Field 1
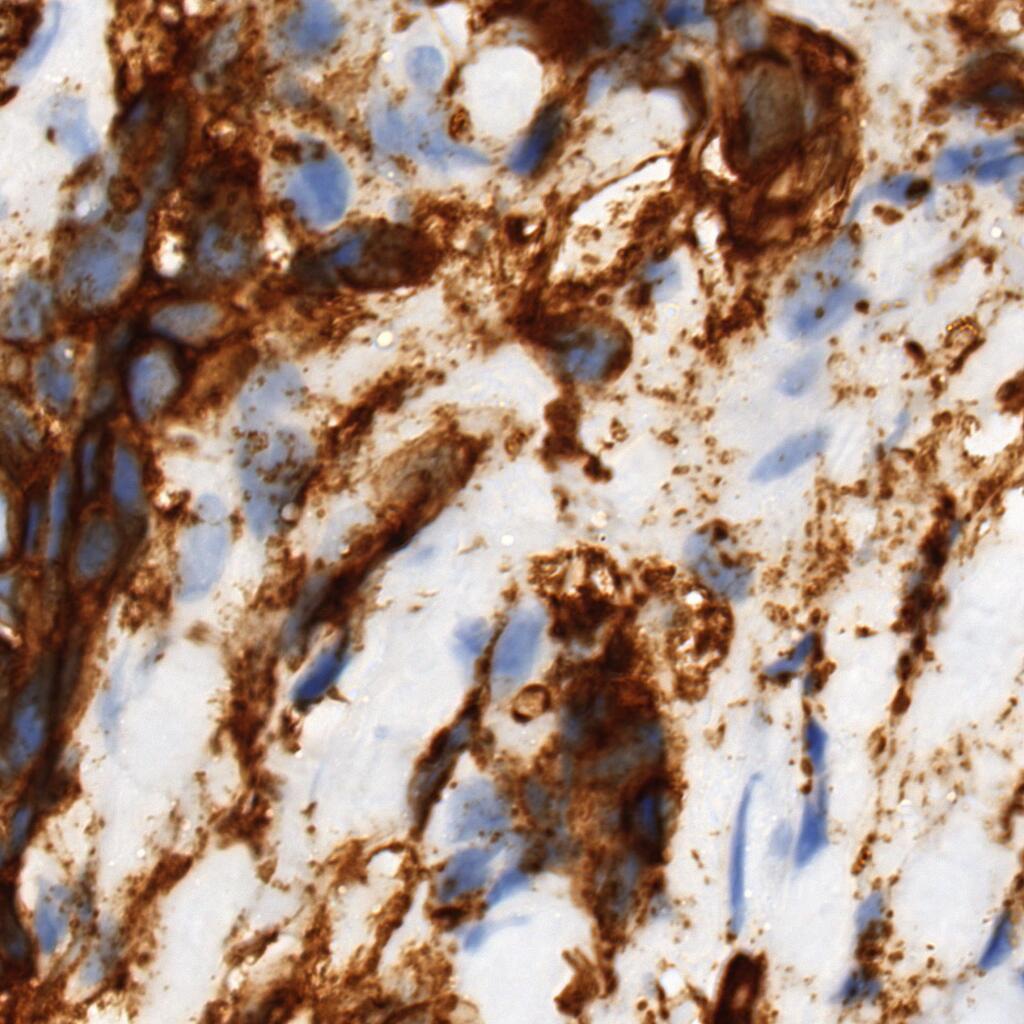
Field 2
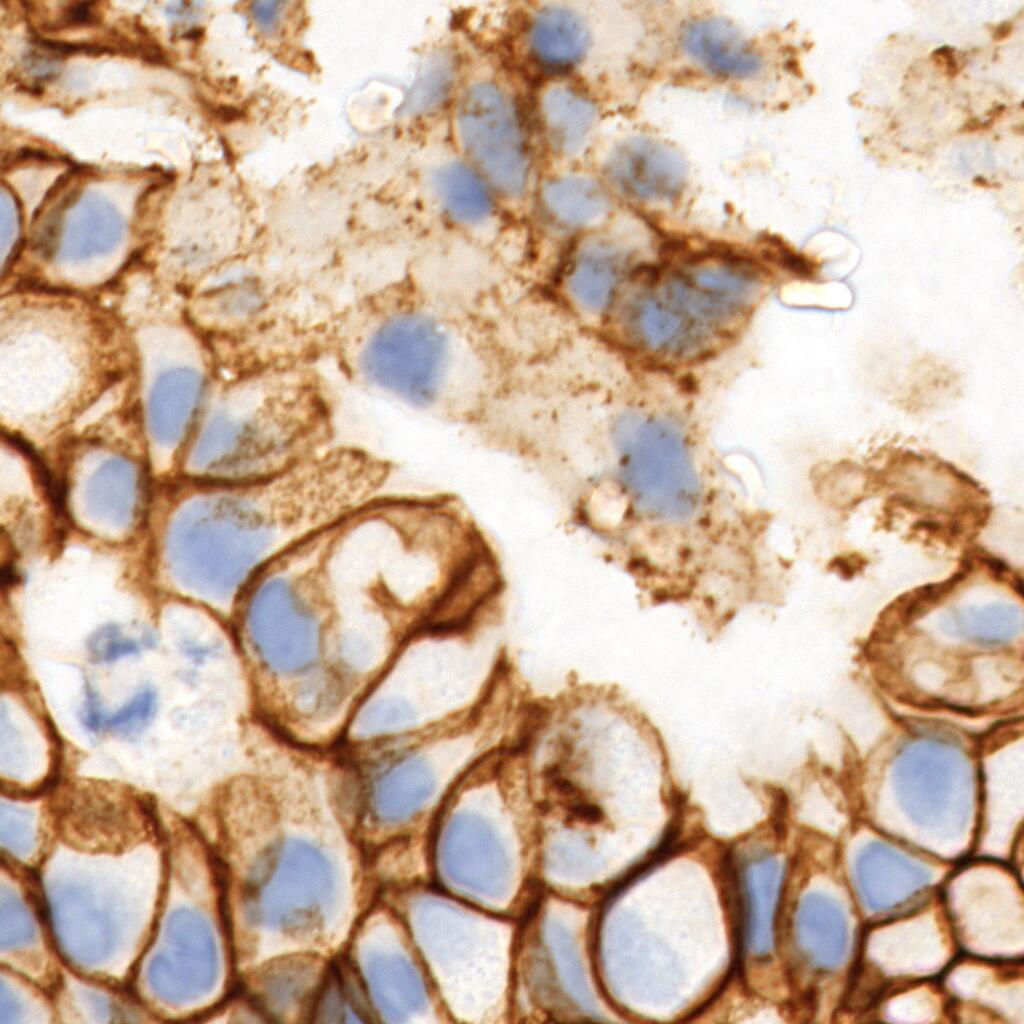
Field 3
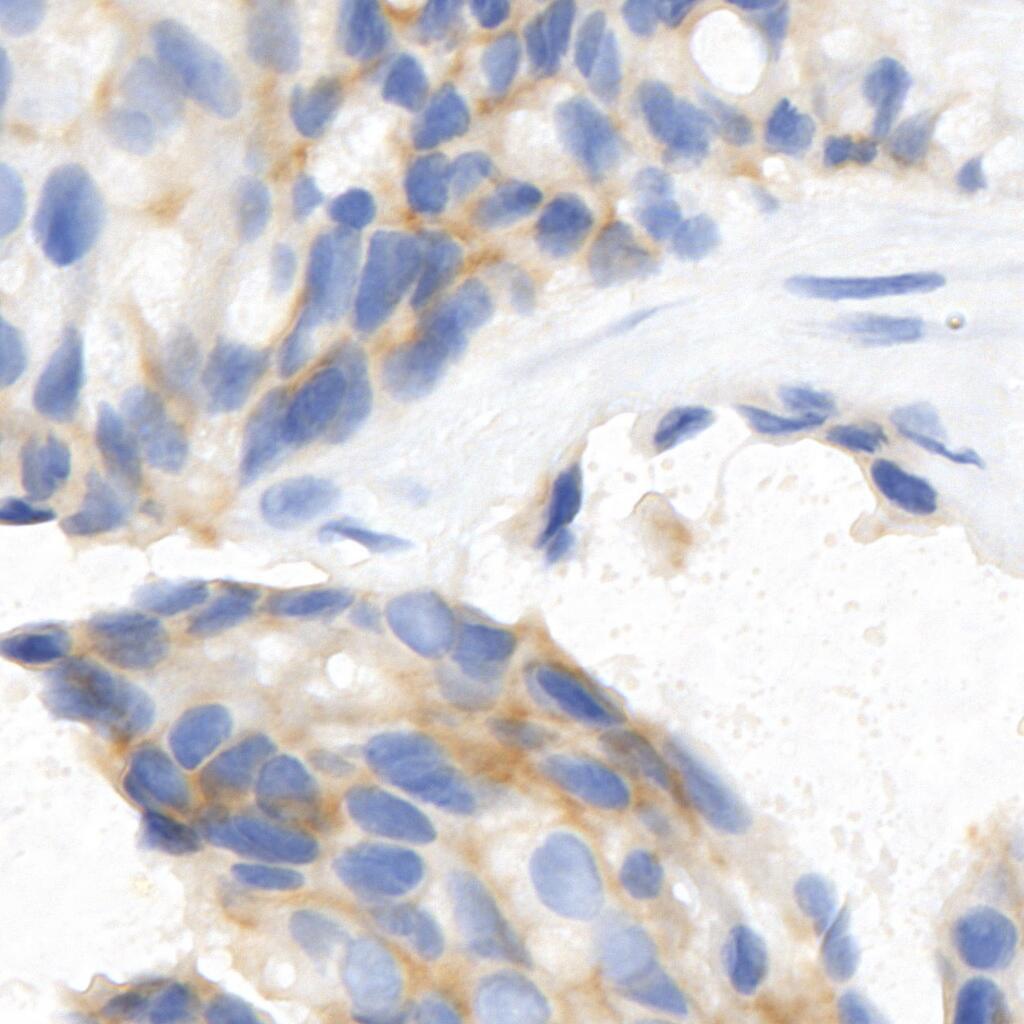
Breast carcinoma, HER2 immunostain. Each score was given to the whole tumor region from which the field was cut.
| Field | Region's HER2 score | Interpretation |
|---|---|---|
| 1 | 3+ | positive |
| 2 | 3+ | positive |
| 3 | 1+ | negative |